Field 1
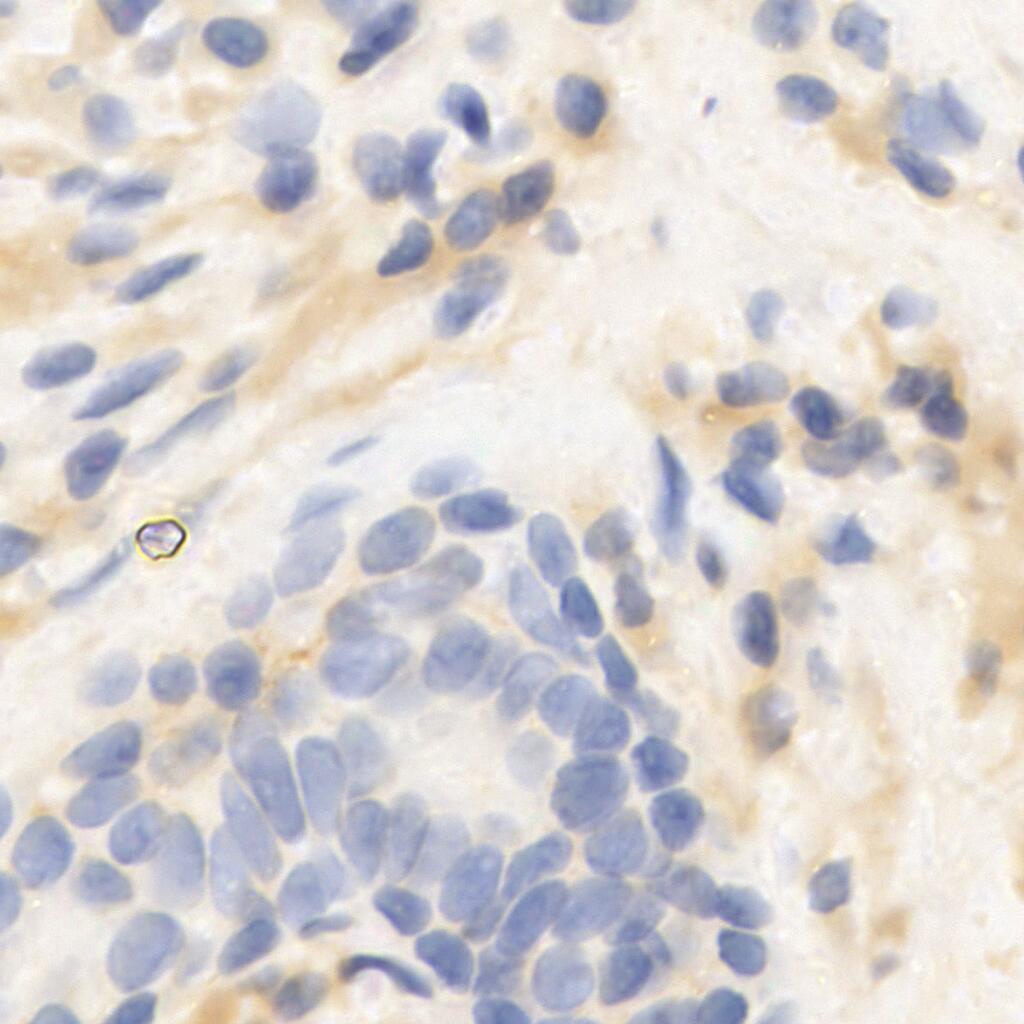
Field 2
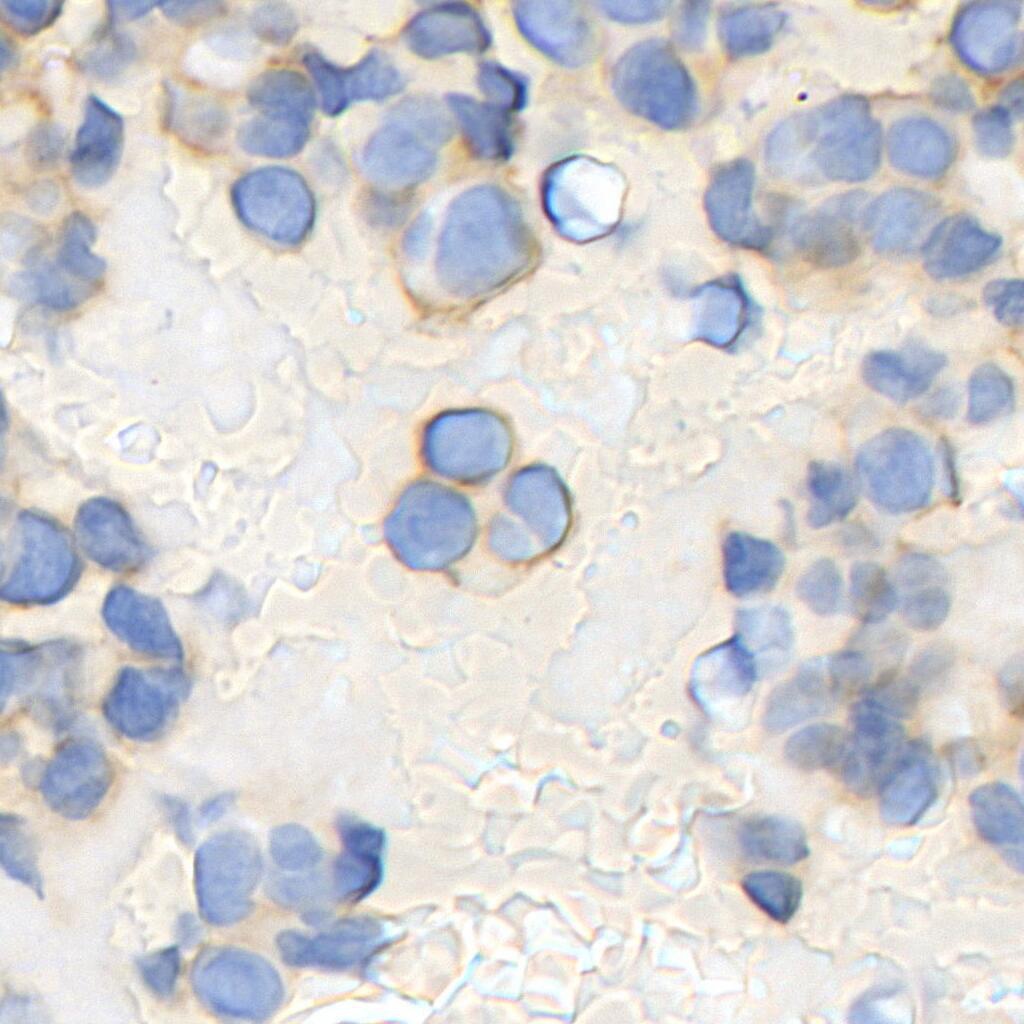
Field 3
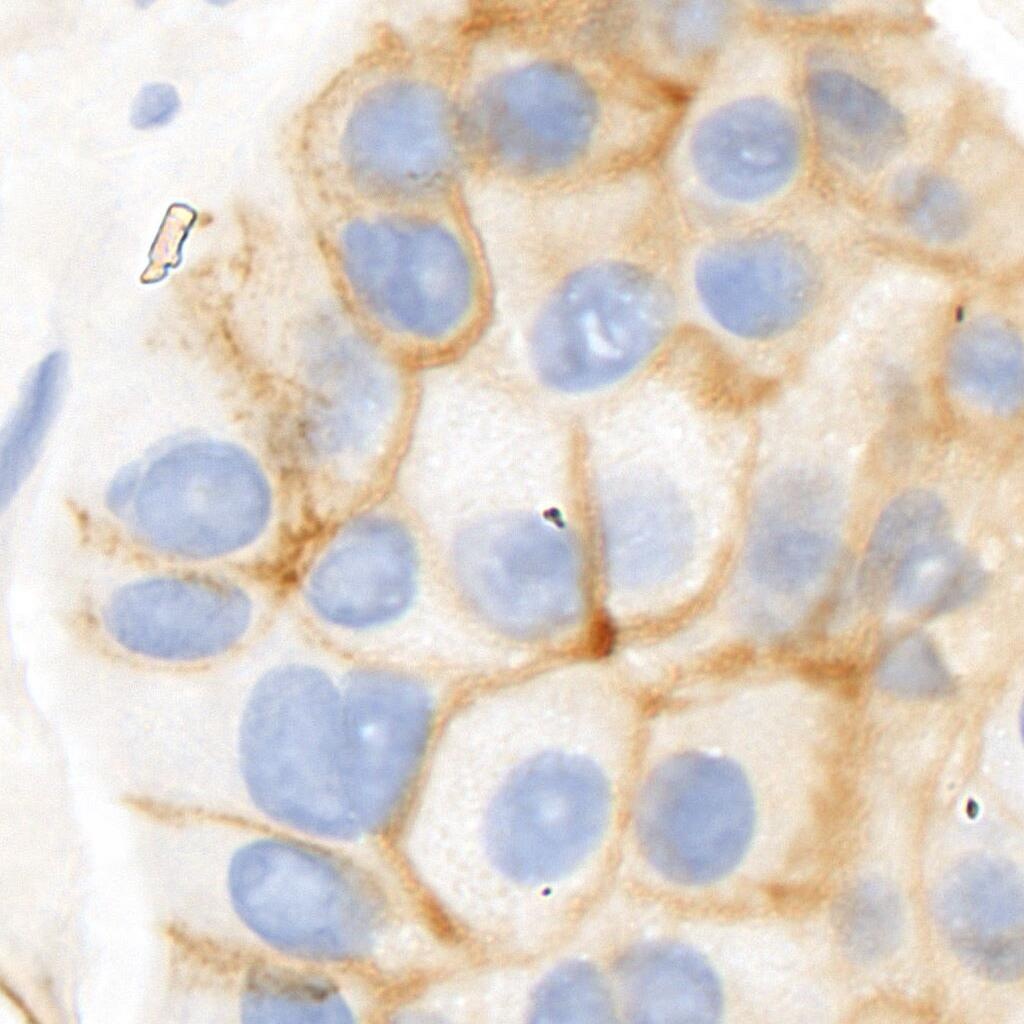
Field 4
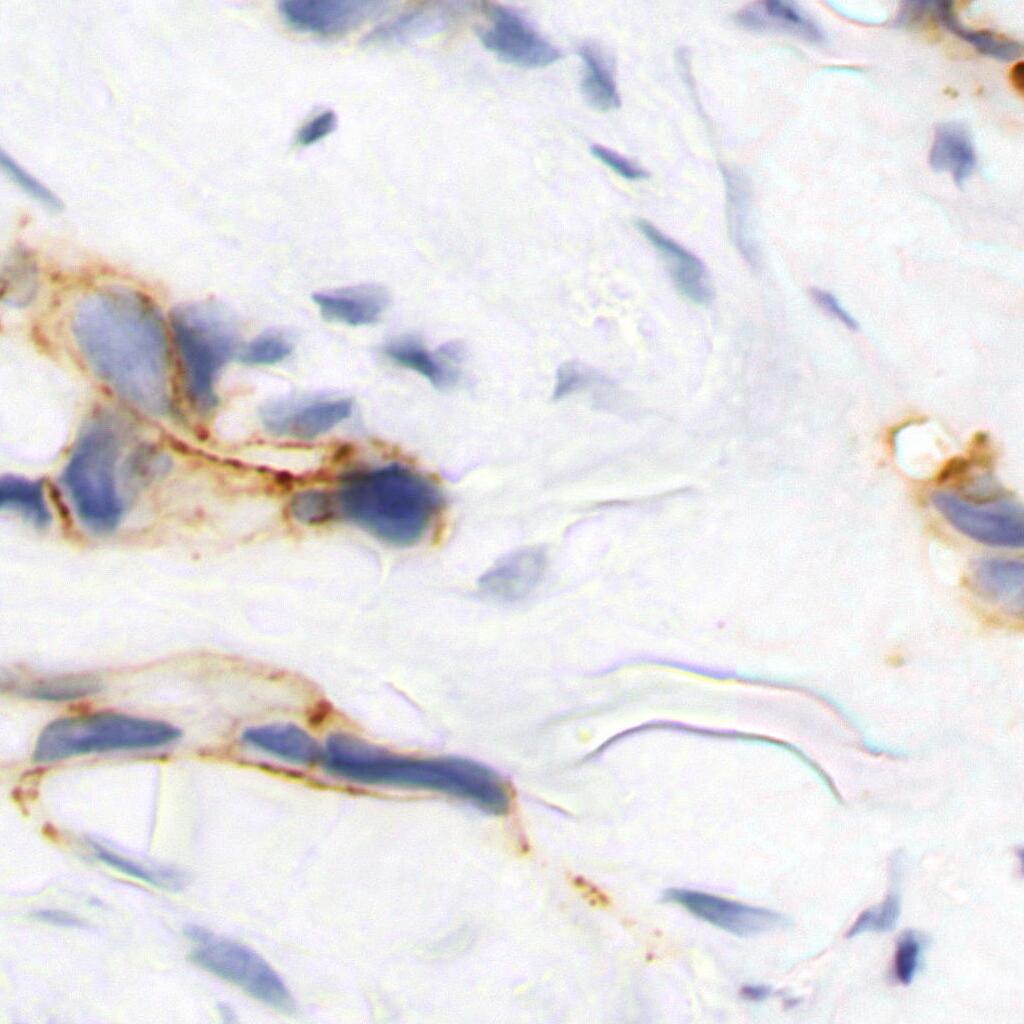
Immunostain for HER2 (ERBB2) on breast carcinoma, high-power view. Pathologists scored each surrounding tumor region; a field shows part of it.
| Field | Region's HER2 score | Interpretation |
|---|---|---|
| 1 | 1+ | negative |
| 2 | 1+ | negative |
| 3 | 2+ | equivocal |
| 4 | 1+ | negative |